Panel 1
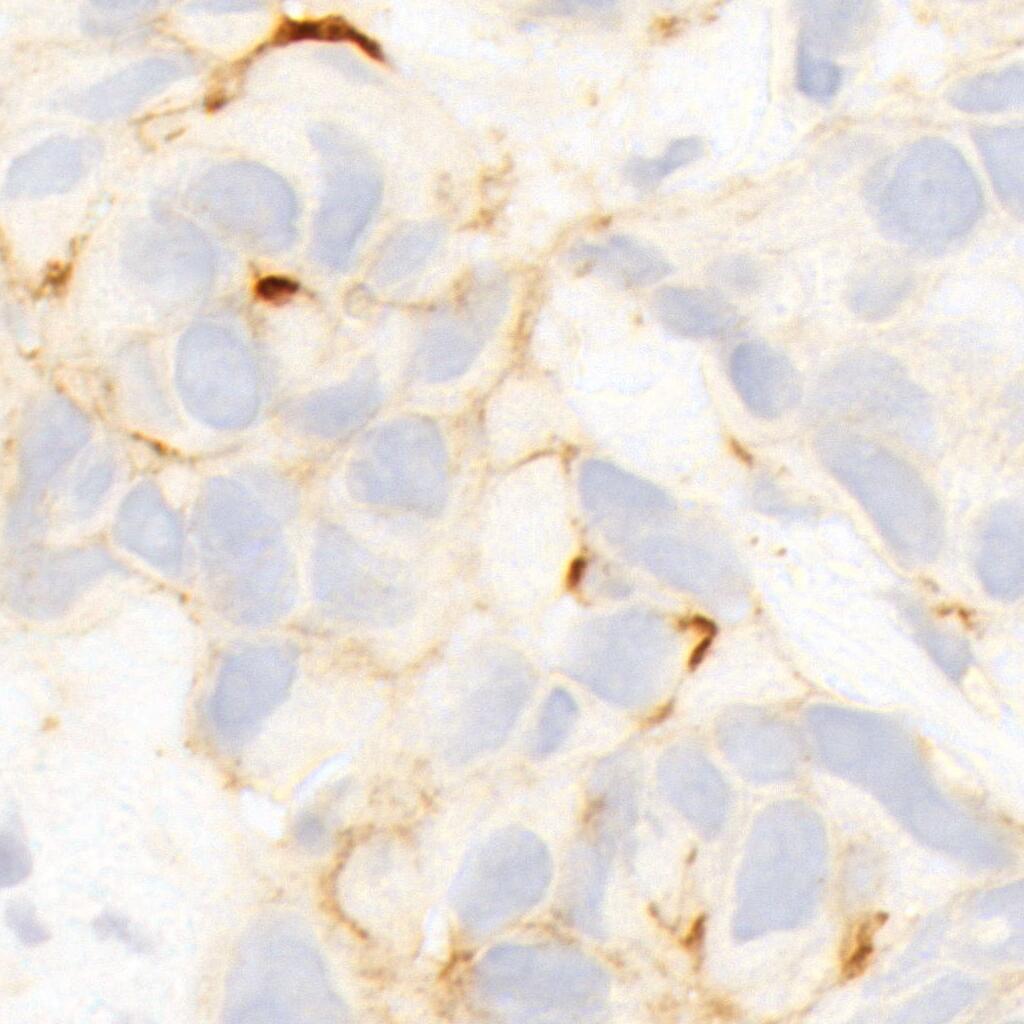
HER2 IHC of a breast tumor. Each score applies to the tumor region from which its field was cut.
HER2 score of the region: 1+
Interpretation: negative
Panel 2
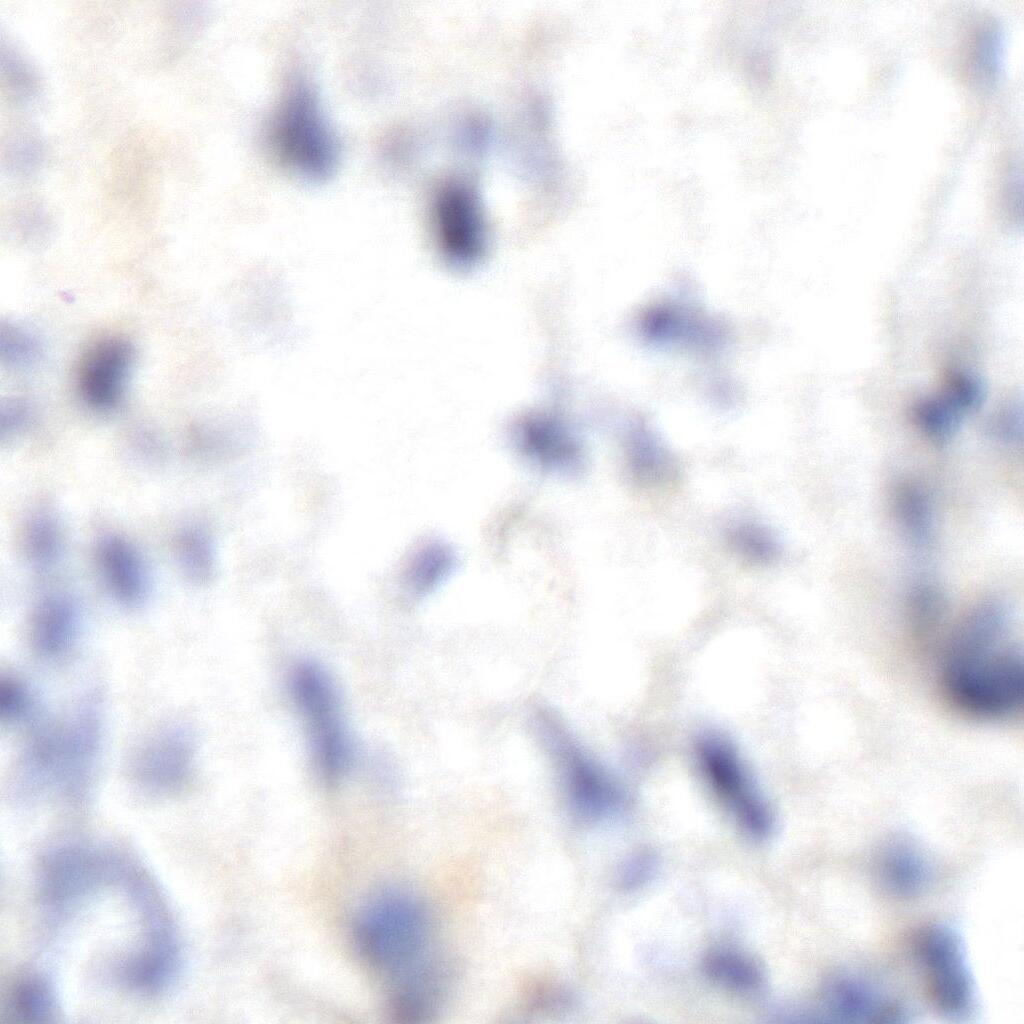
HER2 score of the region: 0
Interpretation: negative
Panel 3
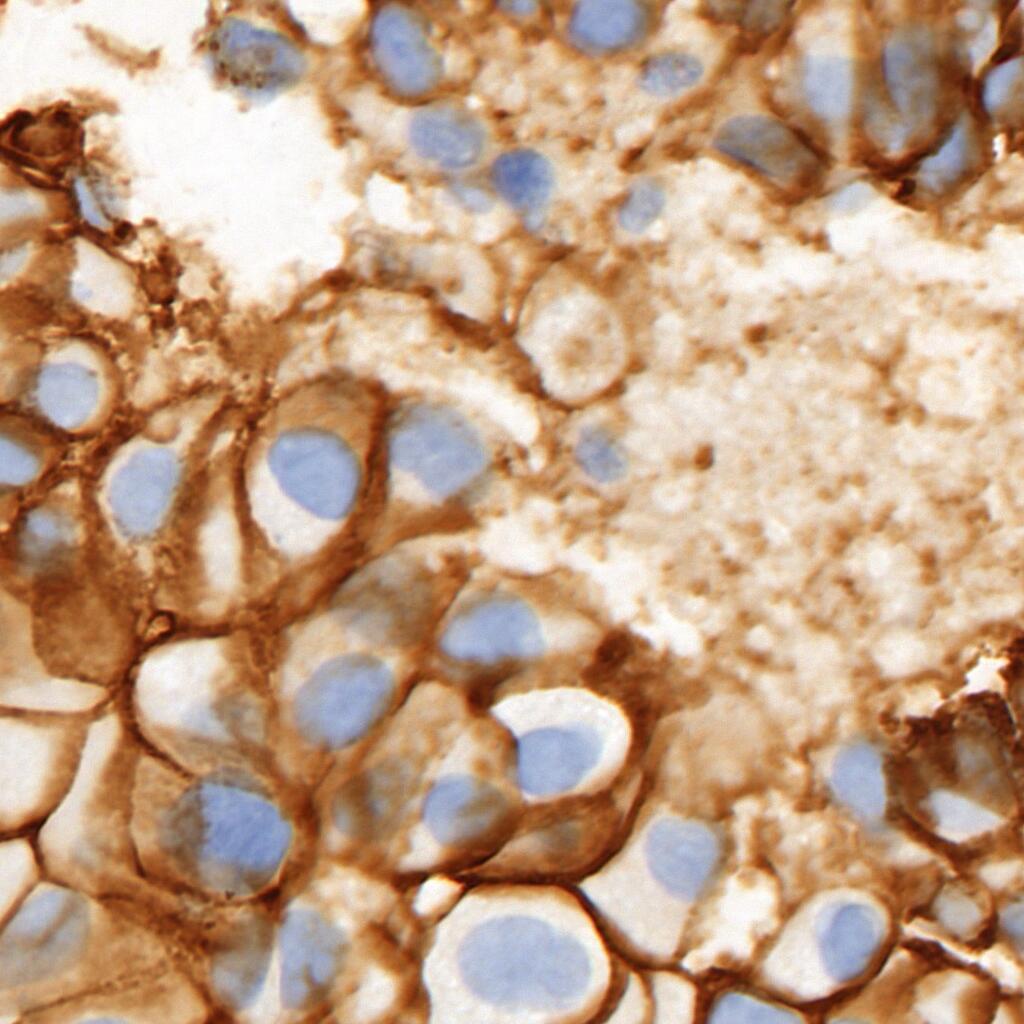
IHC score of the tumor region: 3+
Interpretation: positive